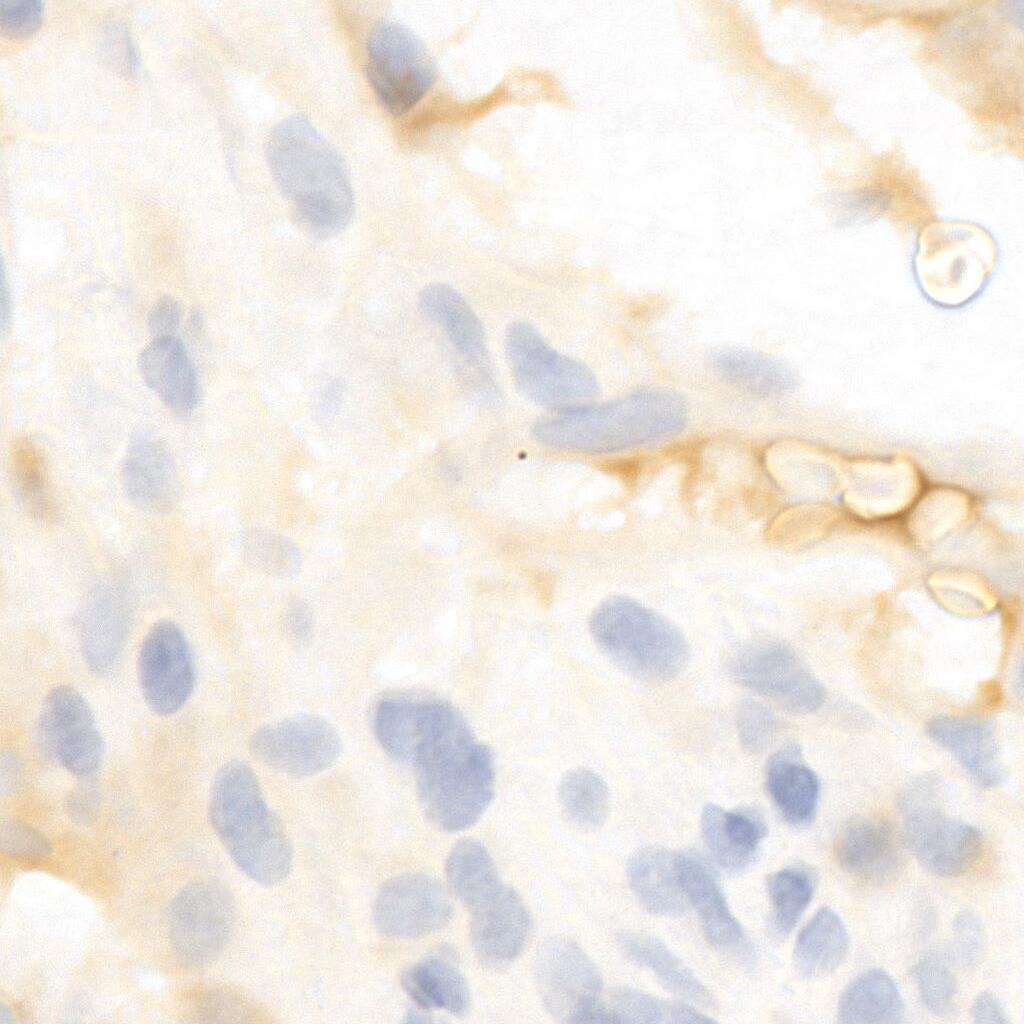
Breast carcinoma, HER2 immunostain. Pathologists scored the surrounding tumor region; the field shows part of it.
The region is negative for HER2 by immunohistochemistry (score 1+).